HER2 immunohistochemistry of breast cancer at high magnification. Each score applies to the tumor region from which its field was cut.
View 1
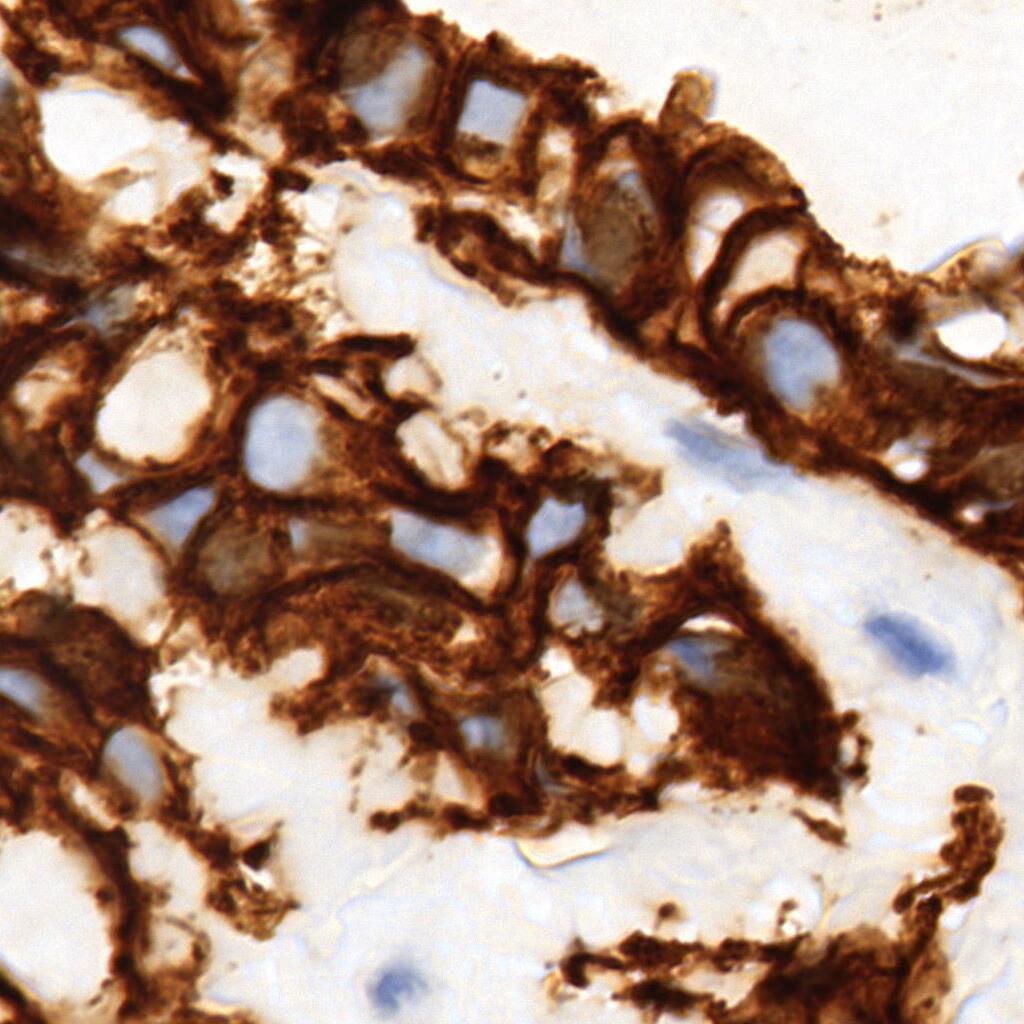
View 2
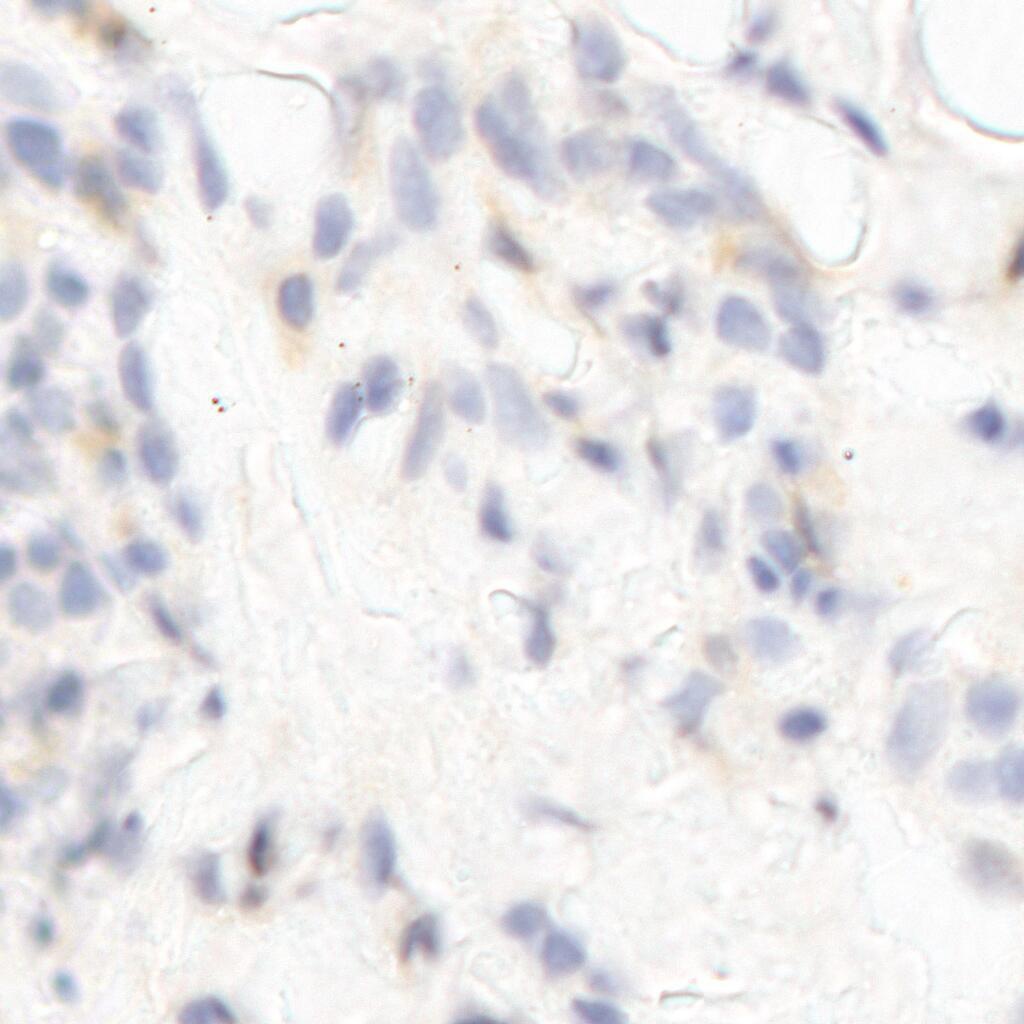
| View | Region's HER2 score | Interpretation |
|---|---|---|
| 1 | 3+ | positive |
| 2 | 0 | negative |